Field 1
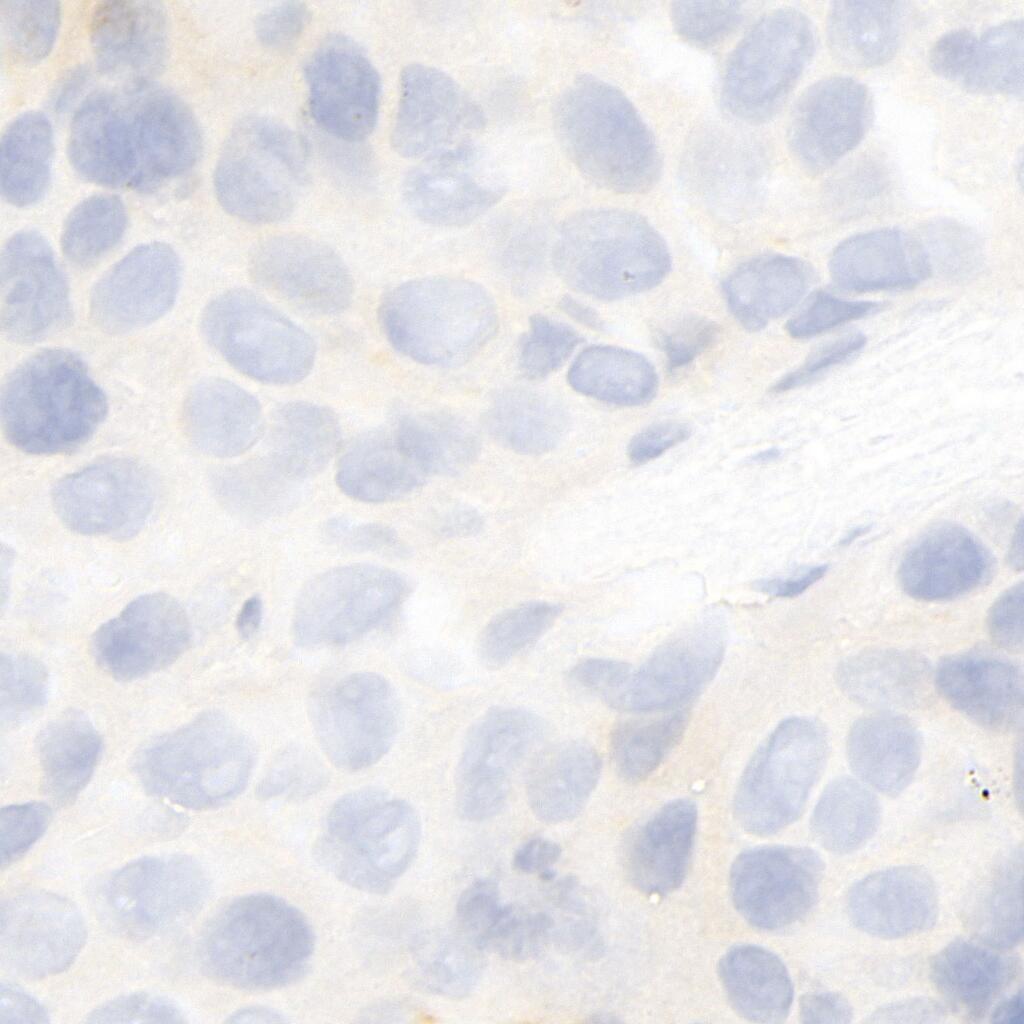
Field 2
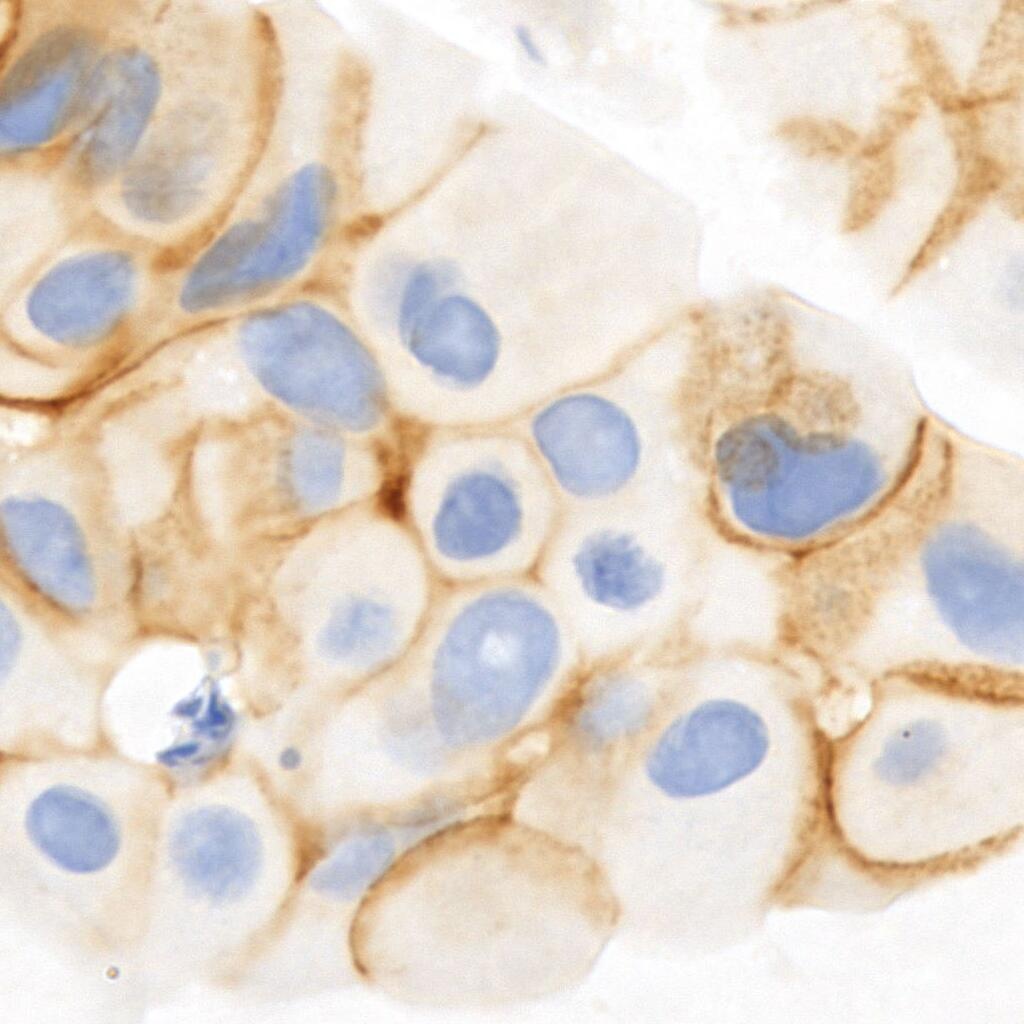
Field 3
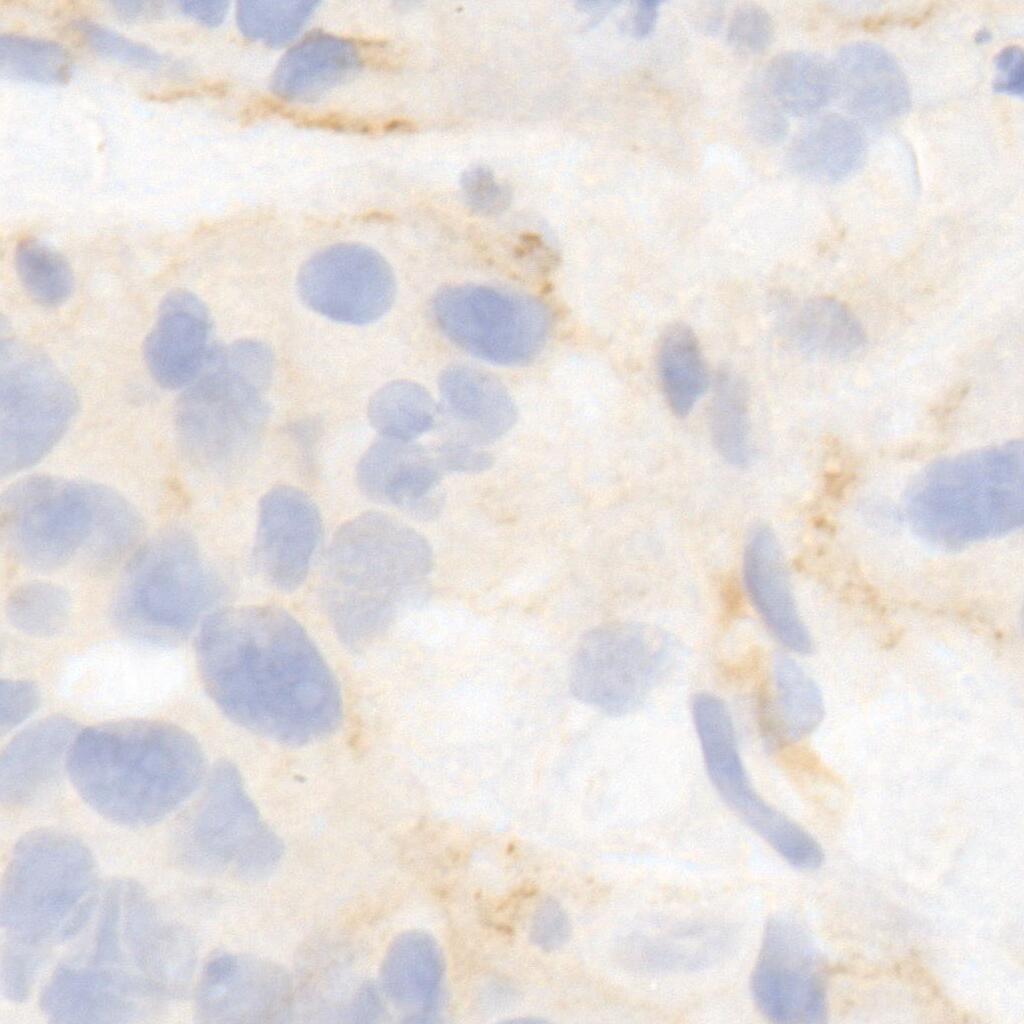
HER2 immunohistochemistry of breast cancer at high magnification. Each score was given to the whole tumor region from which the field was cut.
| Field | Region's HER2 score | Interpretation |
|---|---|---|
| 1 | 0 | negative |
| 2 | 2+ | equivocal |
| 3 | 1+ | negative |